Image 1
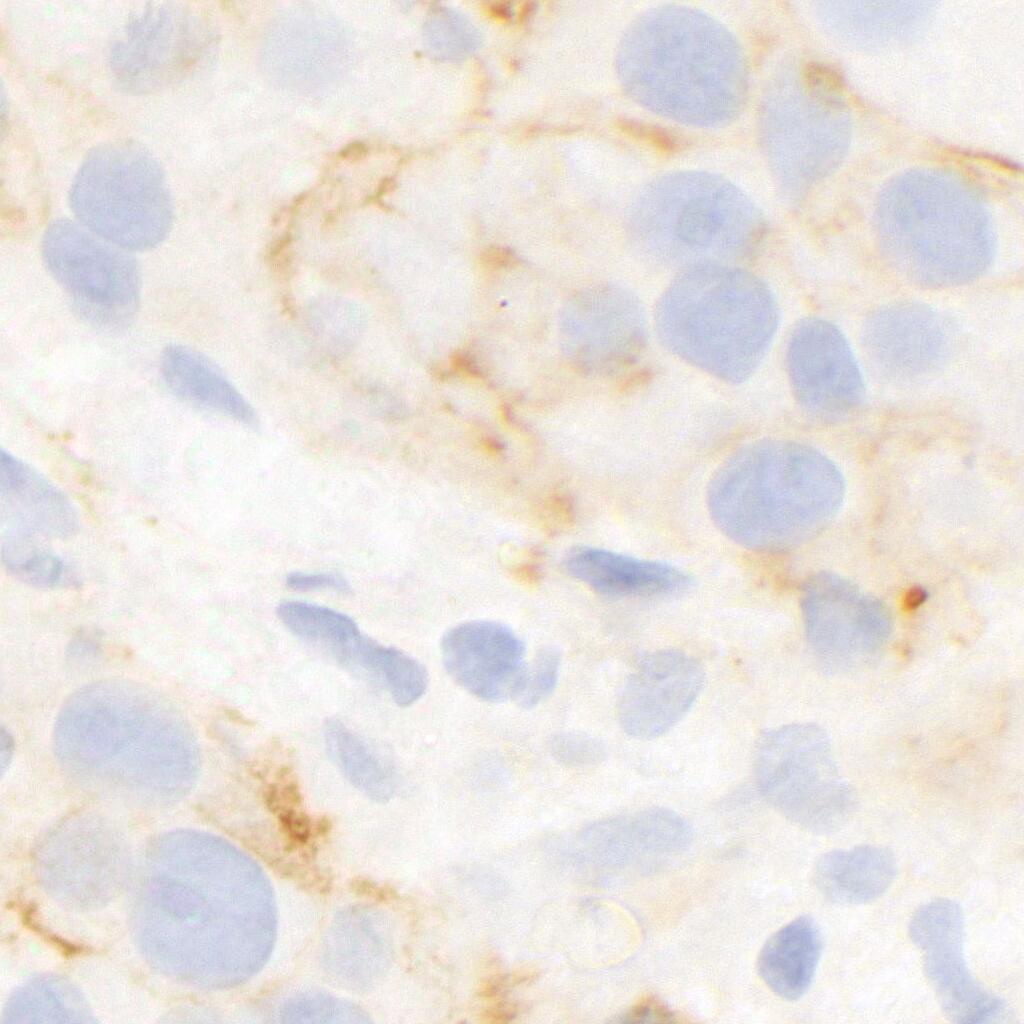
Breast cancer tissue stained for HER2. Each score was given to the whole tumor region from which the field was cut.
HER2 score of the region: 1+ (negative).
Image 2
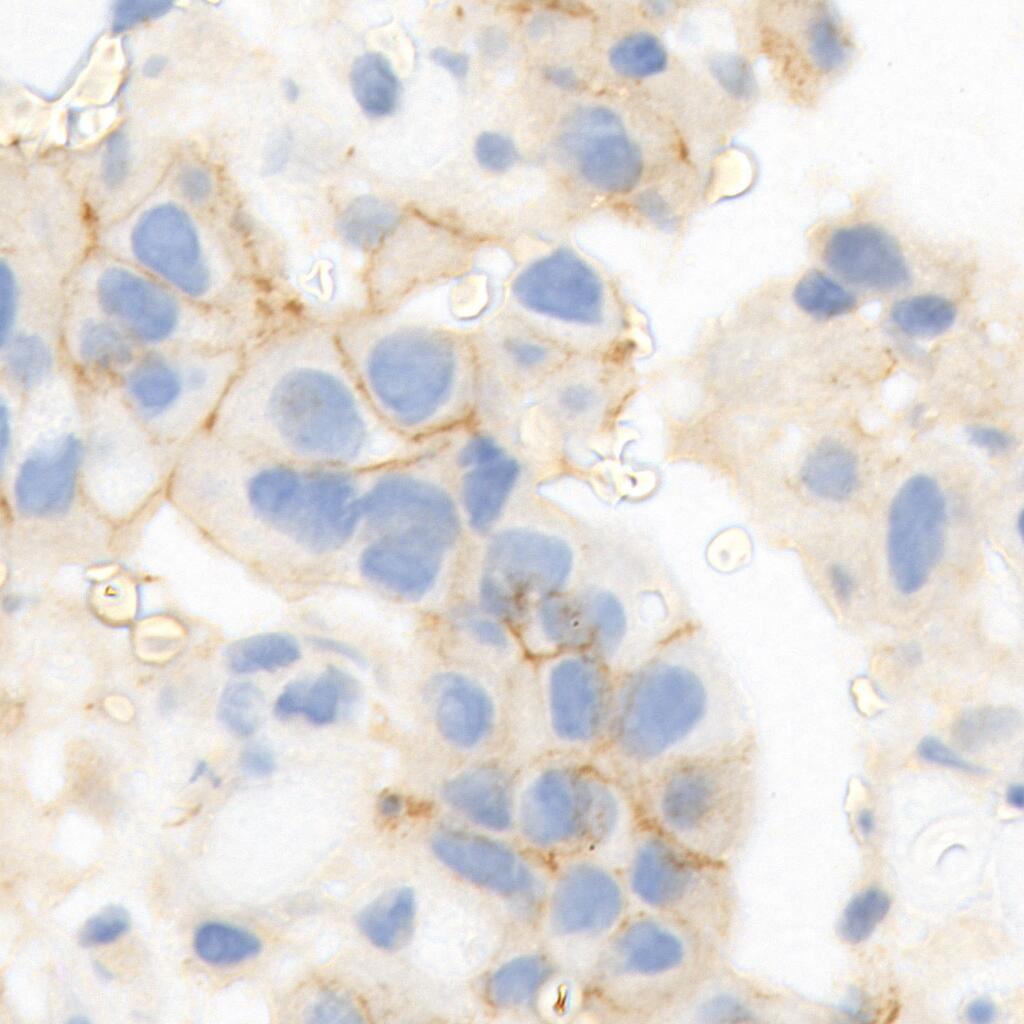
The region scores 1+, a score defined as faint or weak, incomplete membrane staining. The result is negative.